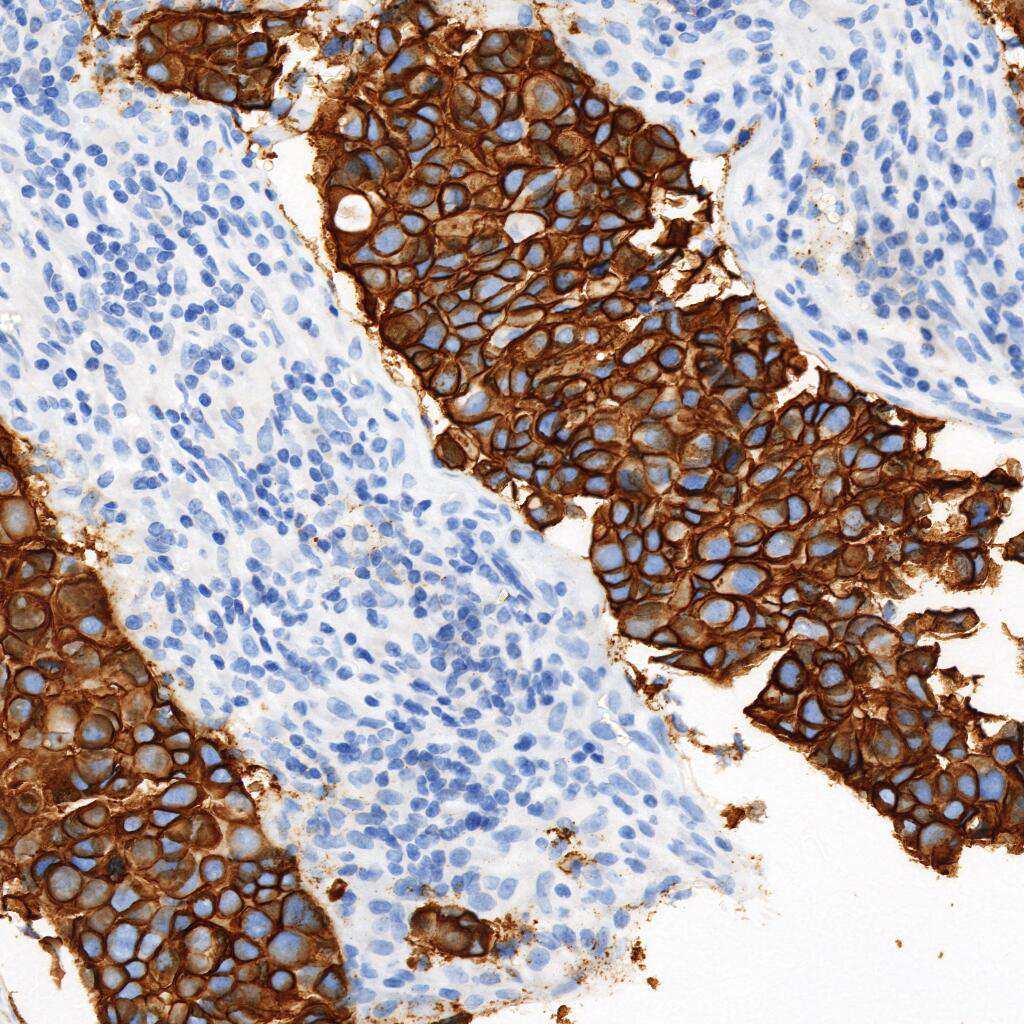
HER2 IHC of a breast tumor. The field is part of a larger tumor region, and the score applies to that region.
IHC score of the tumor region: 3+, positive. This score means strong, complete circumferential membrane staining in more than 10% of tumor cells.